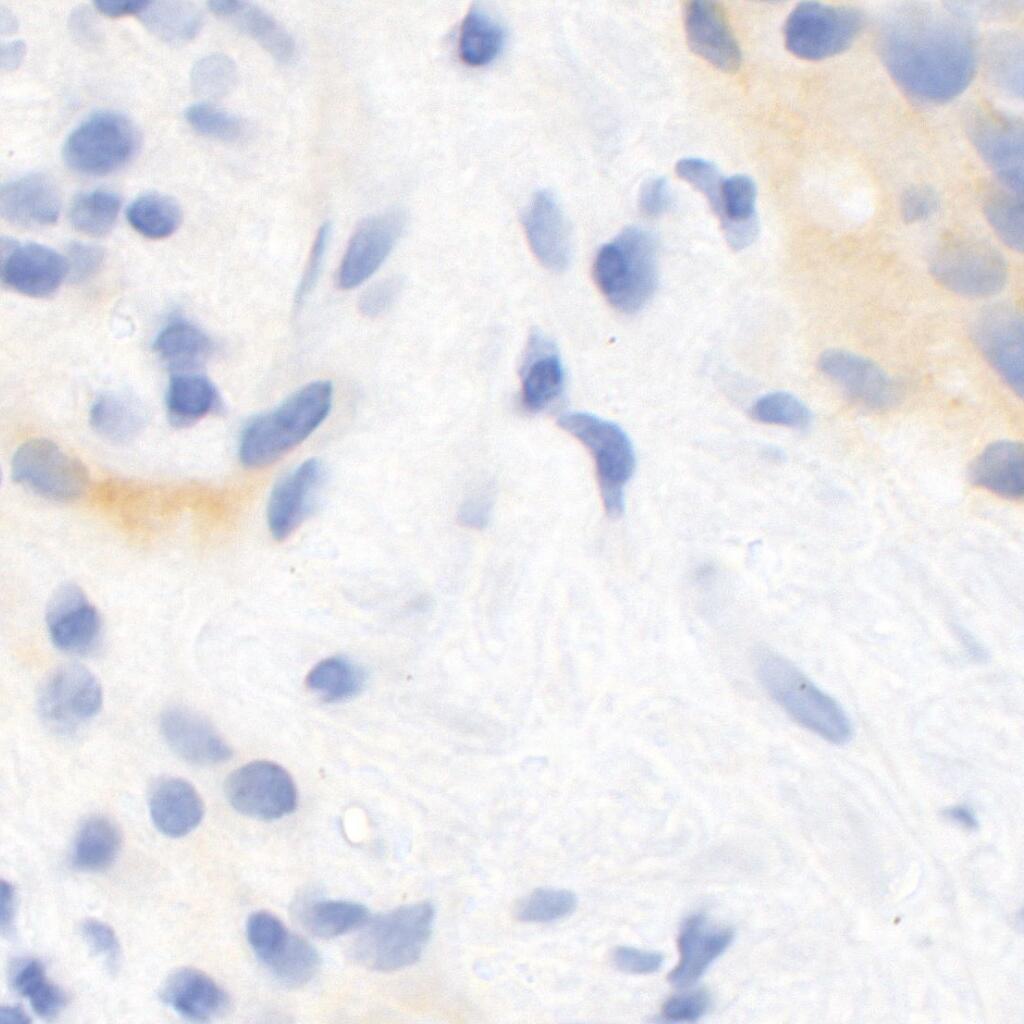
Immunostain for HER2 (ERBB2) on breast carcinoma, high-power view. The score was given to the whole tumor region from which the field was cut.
{"region_her2_ihc_score": "0", "interpretation": "negative"}